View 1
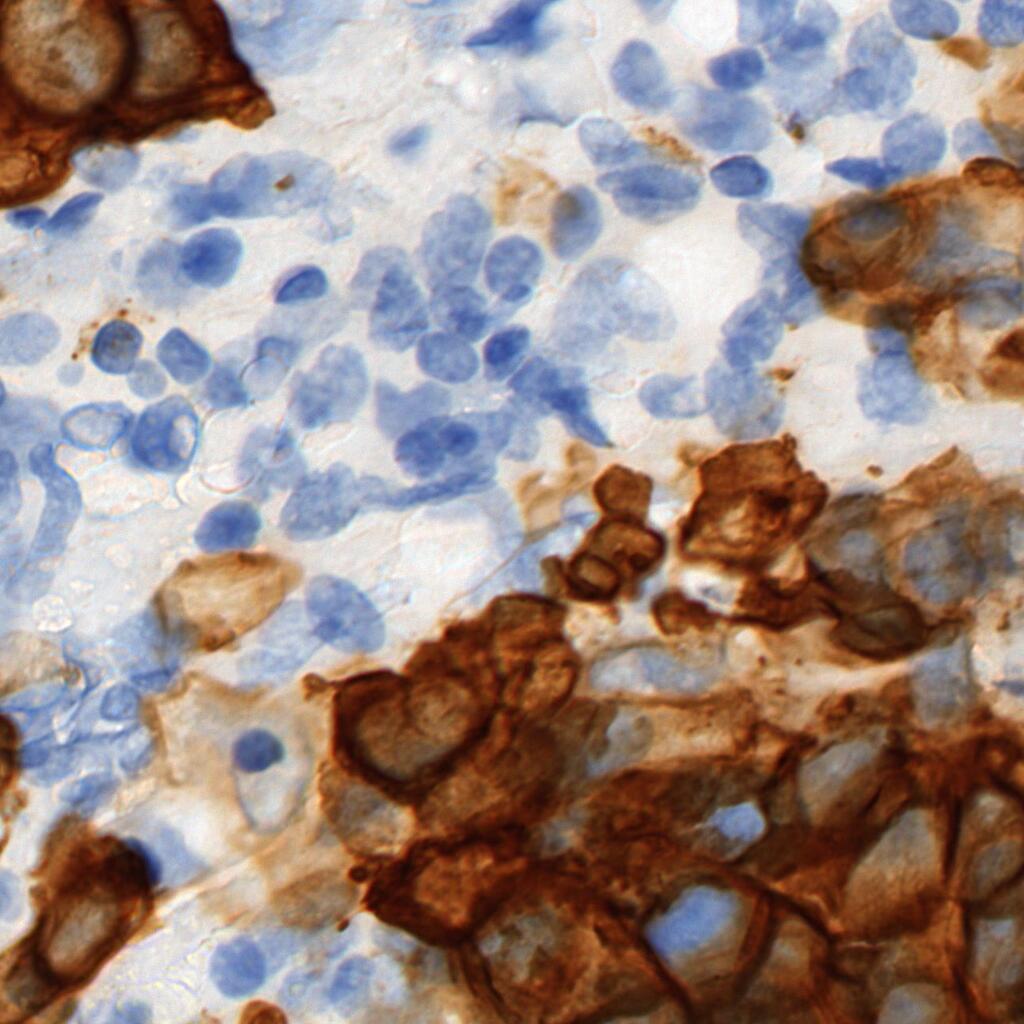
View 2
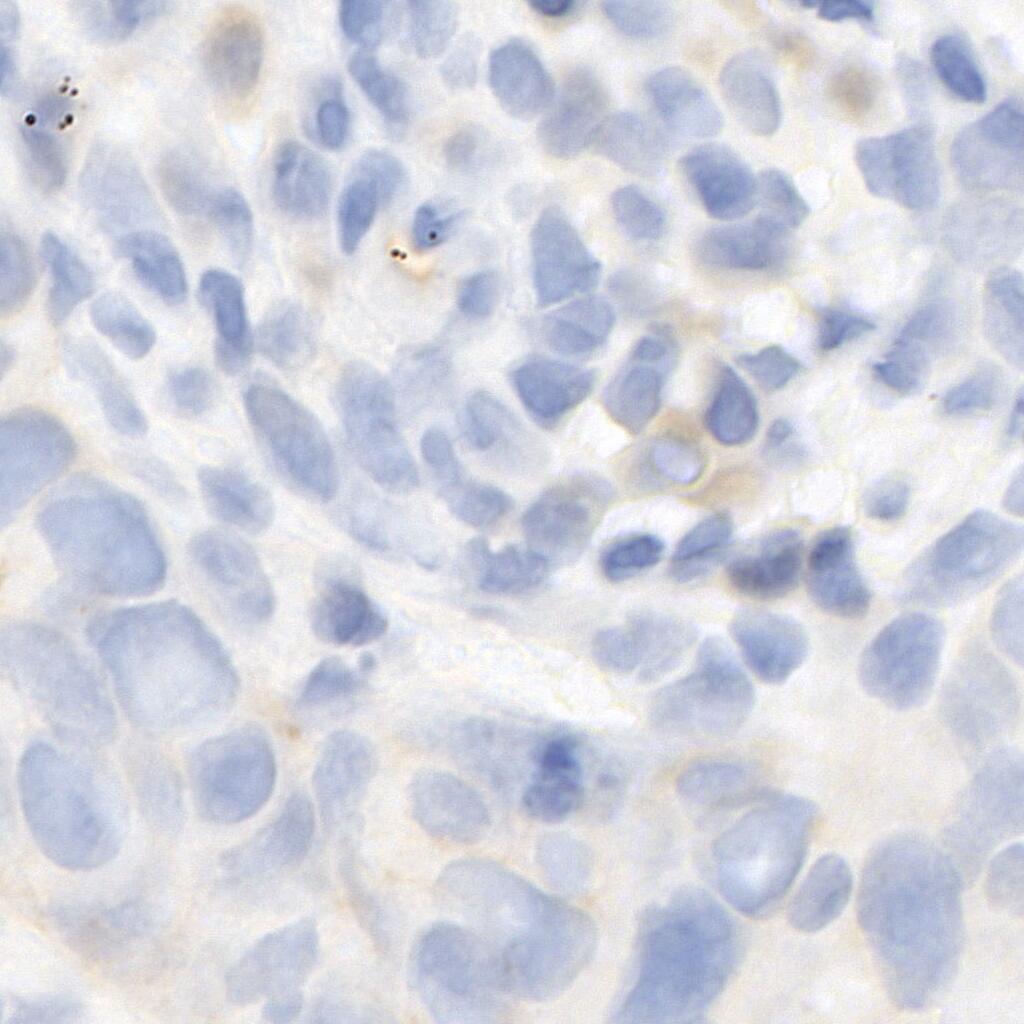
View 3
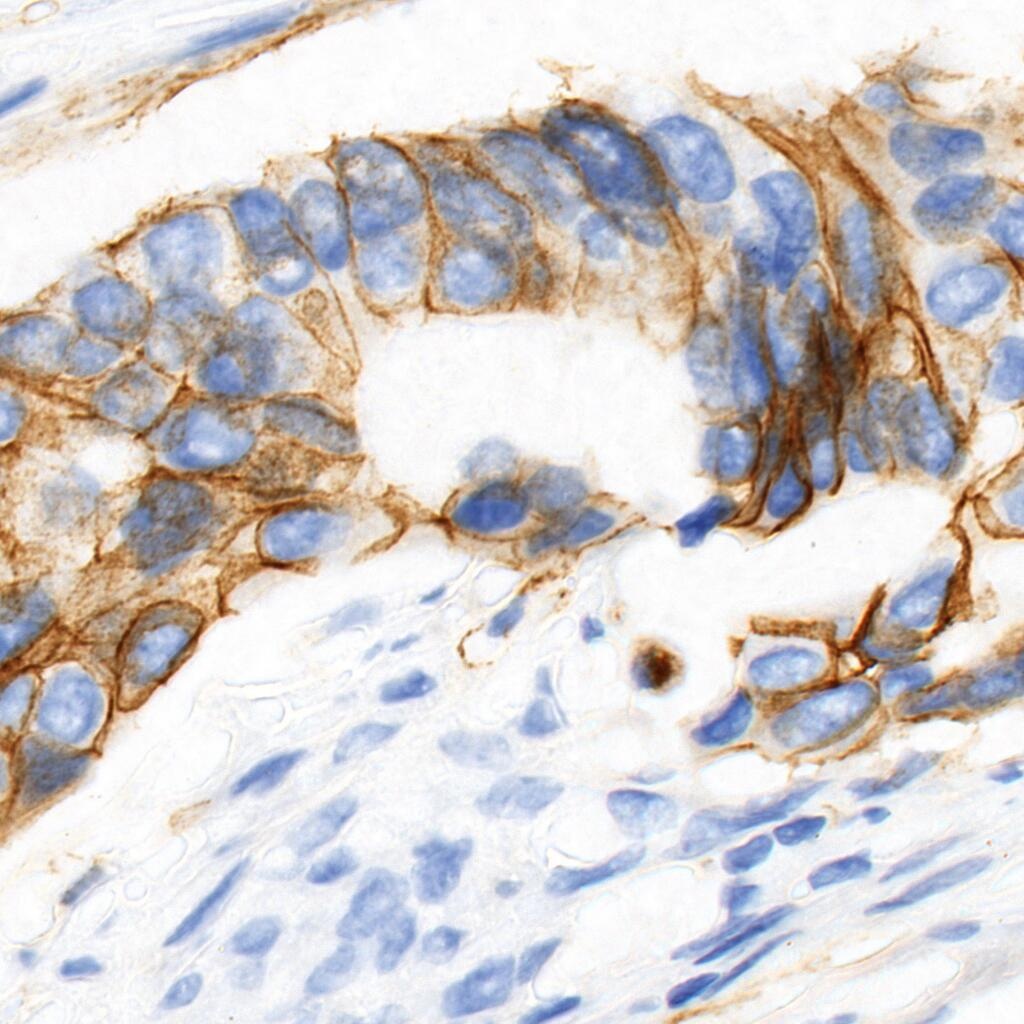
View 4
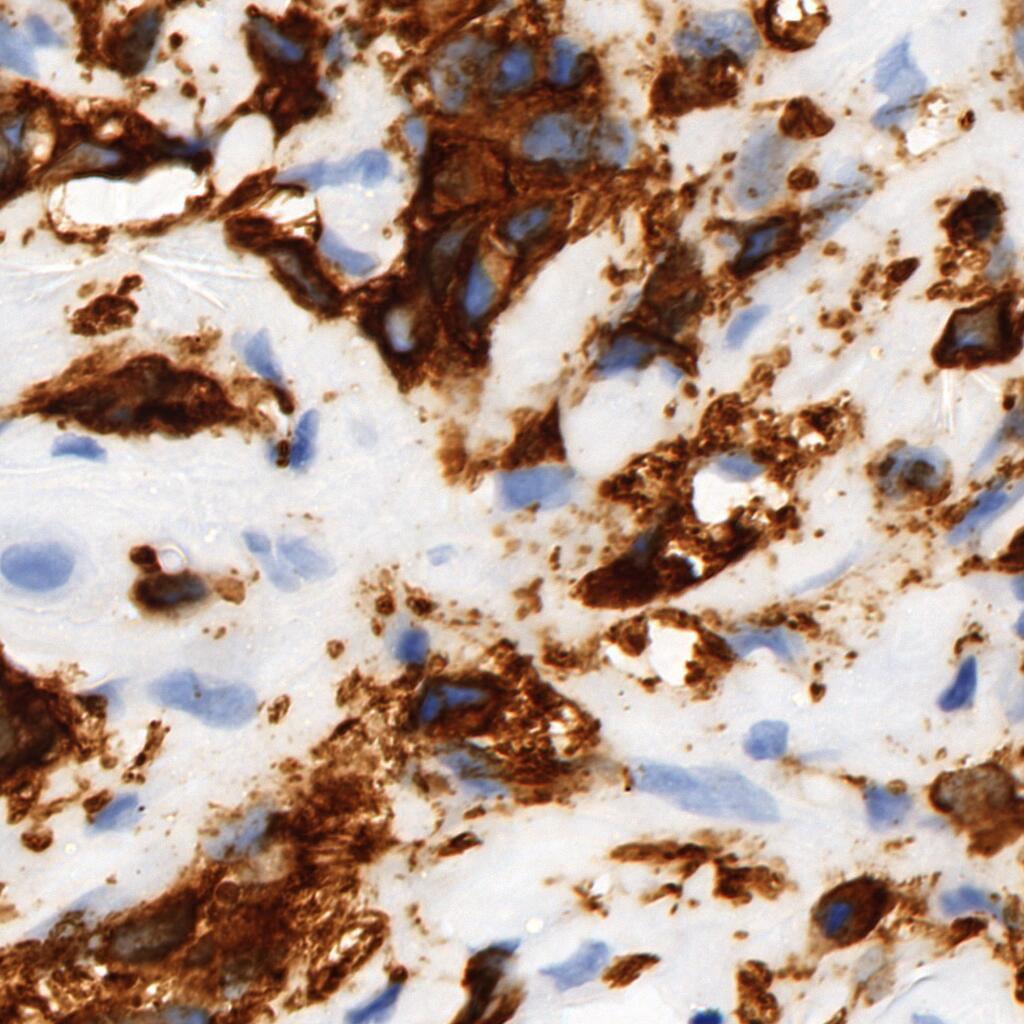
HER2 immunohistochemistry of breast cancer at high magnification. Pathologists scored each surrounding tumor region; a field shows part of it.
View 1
The region scores 3+, which is positive.
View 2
The region scores 0, which is negative.
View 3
The region scores 2+, a score defined as weak to moderate circumferential membrane staining in over 10% of tumor cells. The result is equivocal.
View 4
The region is positive for HER2 by immunohistochemistry (score 3+).